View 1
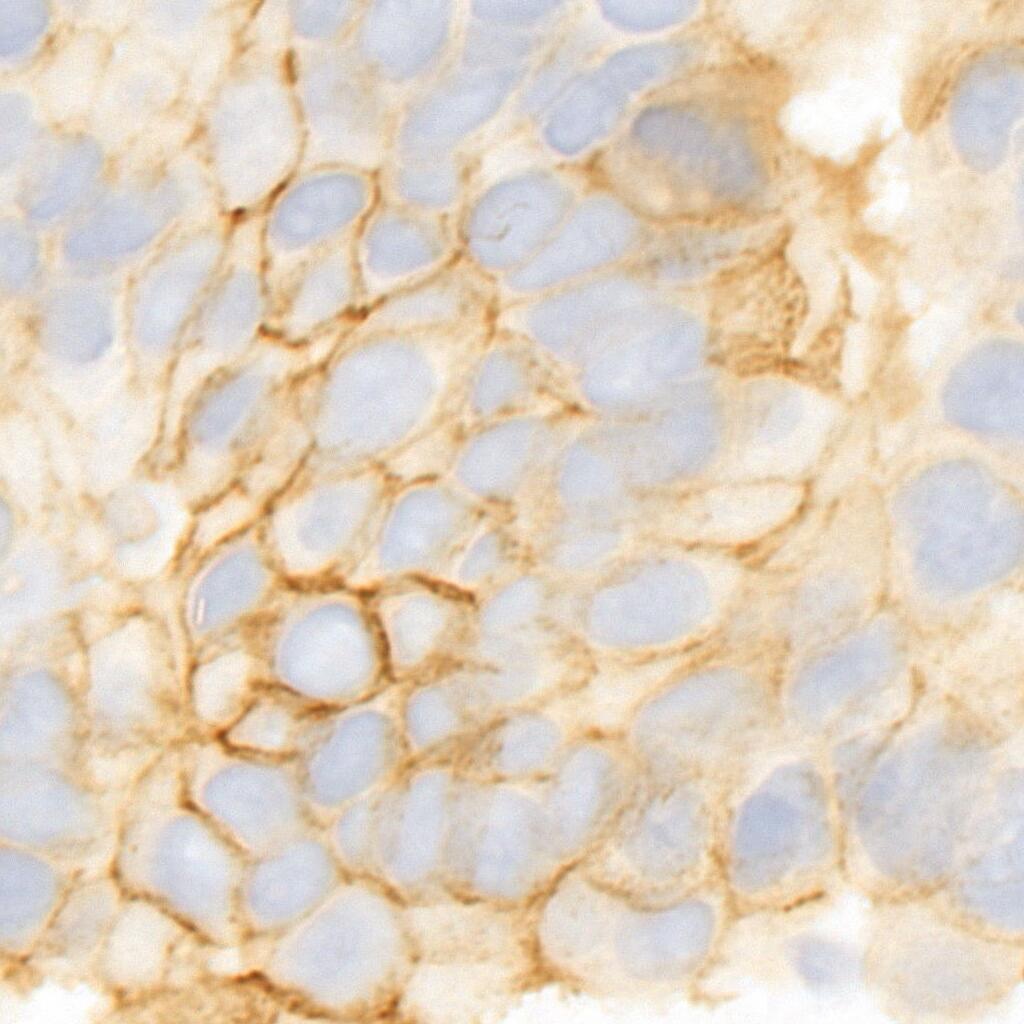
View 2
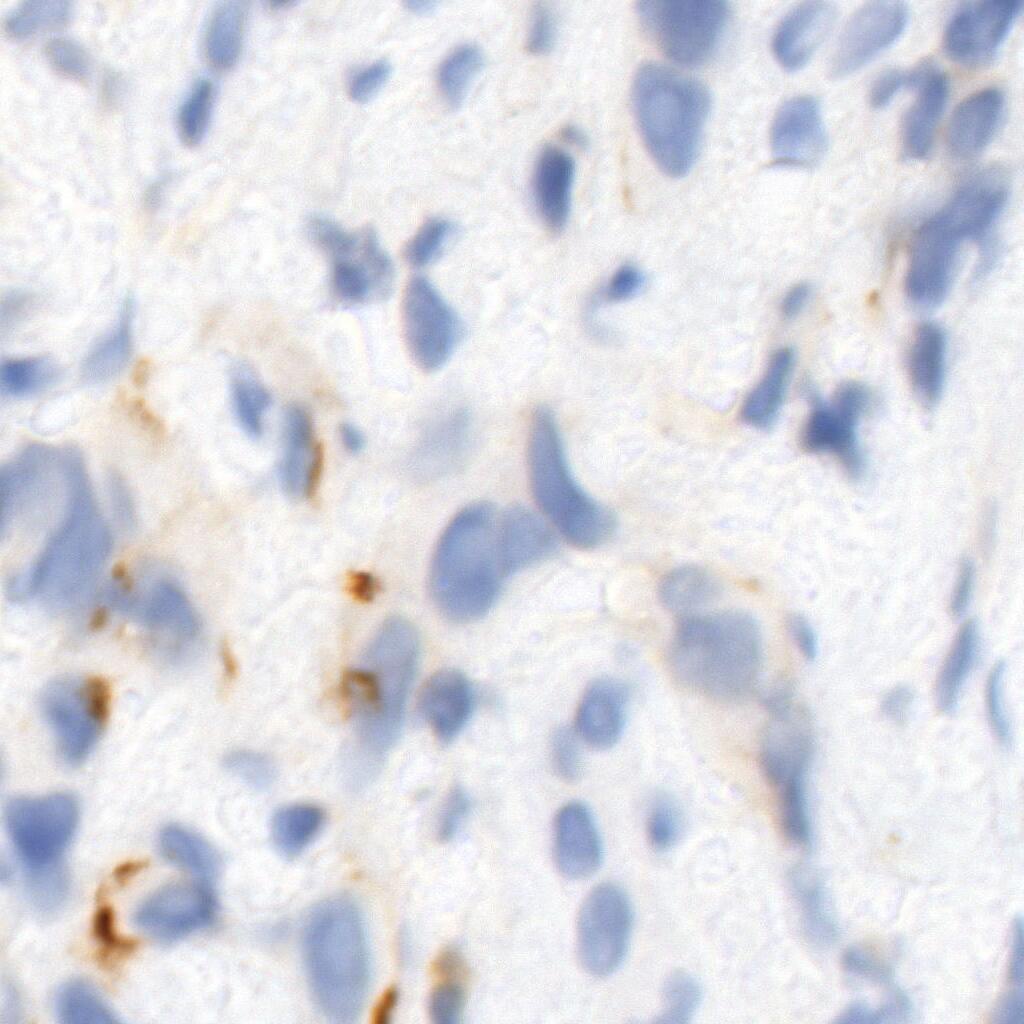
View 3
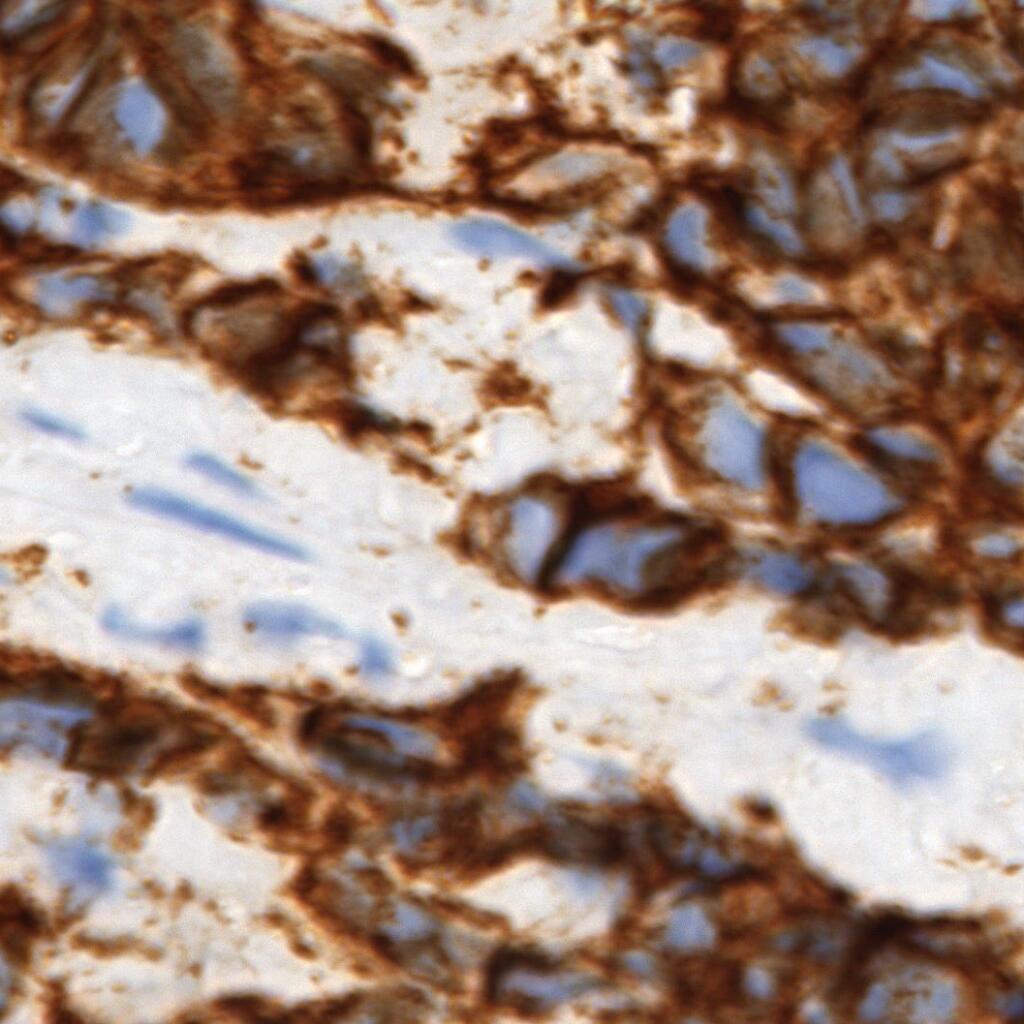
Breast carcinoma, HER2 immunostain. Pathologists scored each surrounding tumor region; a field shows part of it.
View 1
{"region_her2_score": "1+", "interpretation": "negative"}
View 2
{"region_her2_ihc_score": "1+", "interpretation": "negative"}
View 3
{"region_her2_score": "3+", "interpretation": "positive"}